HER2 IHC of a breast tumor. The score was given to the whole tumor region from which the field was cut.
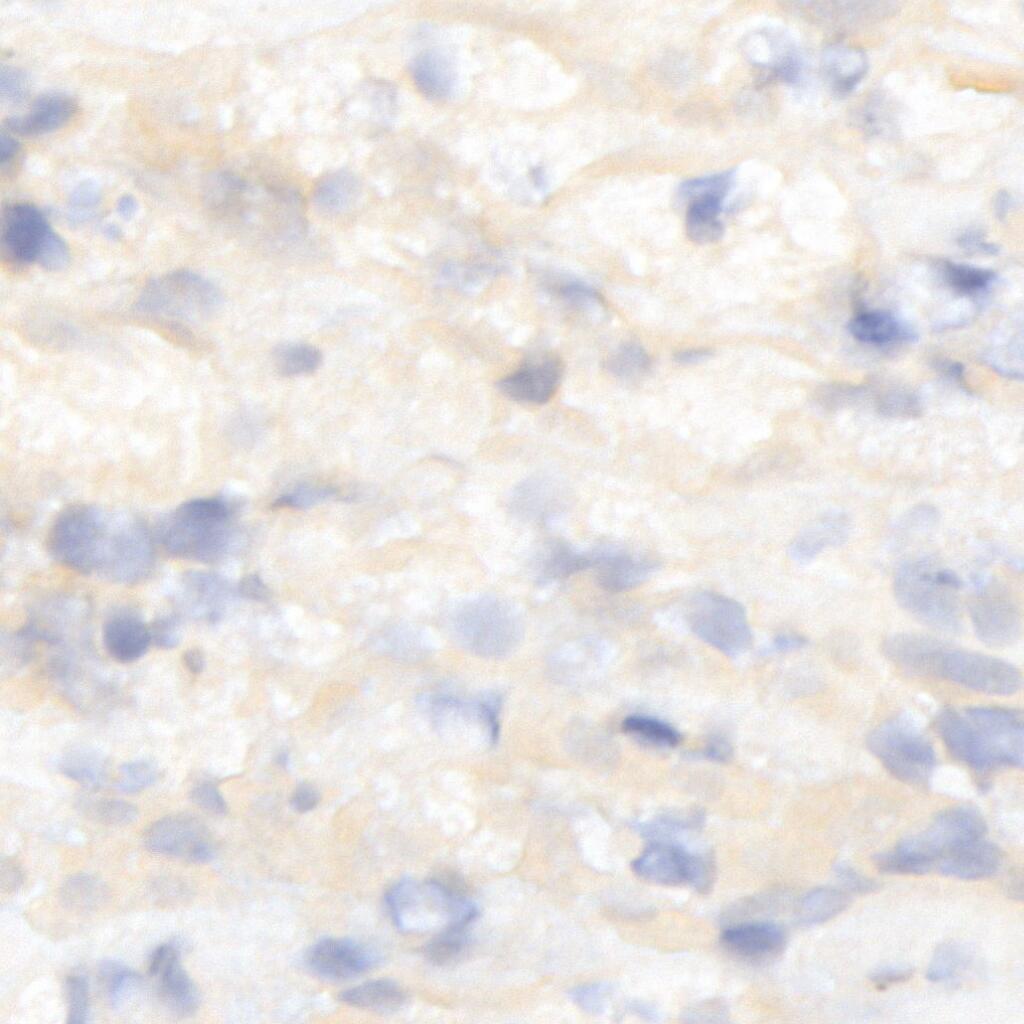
{"region_her2_score": "0", "interpretation": "negative"}